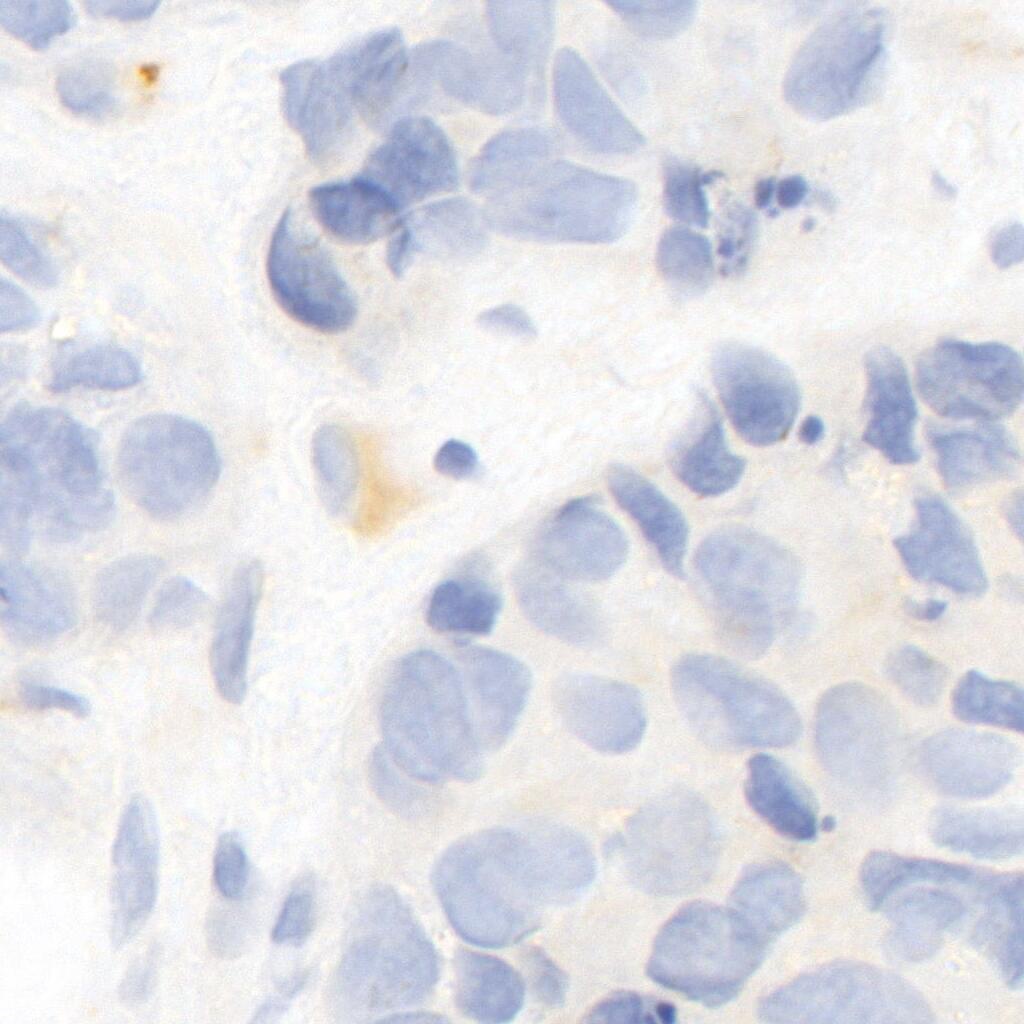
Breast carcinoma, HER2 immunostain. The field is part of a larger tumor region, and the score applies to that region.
HER2 score of the region: 0 (negative).